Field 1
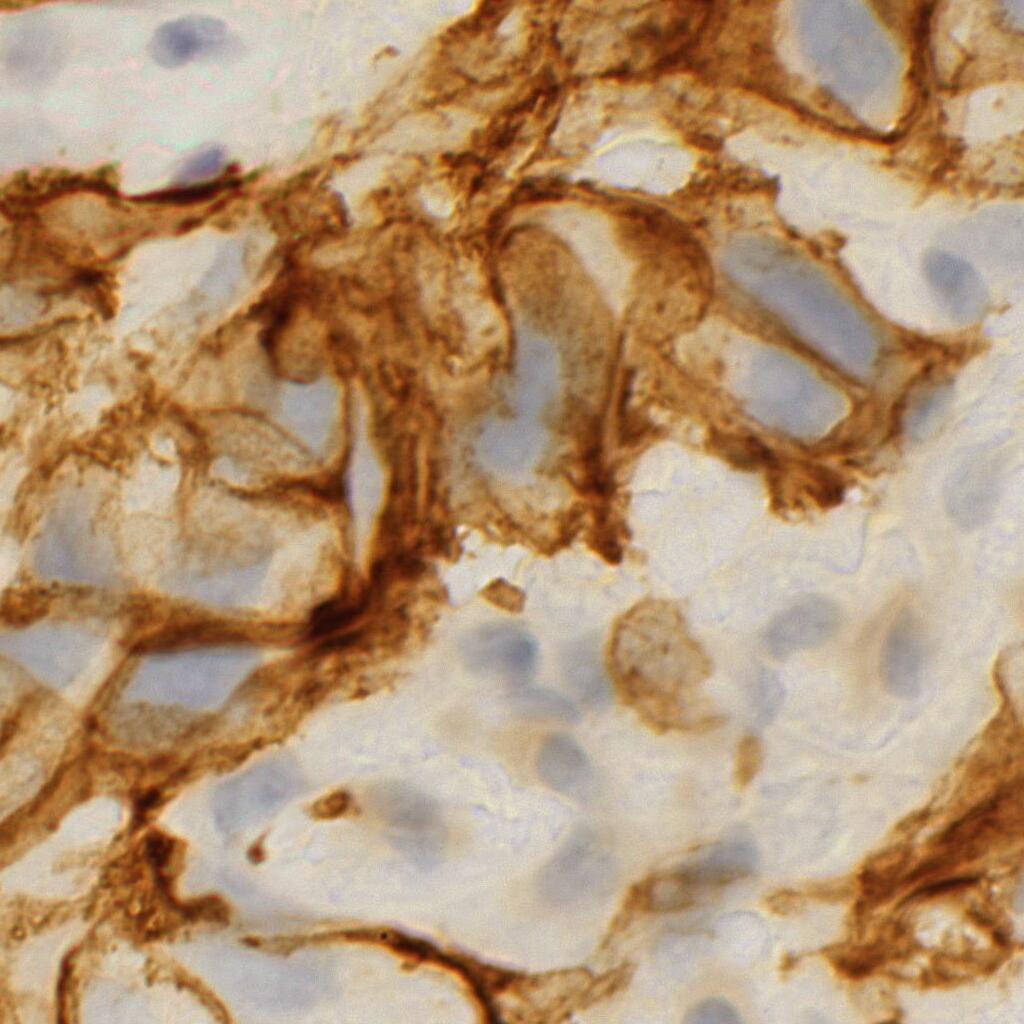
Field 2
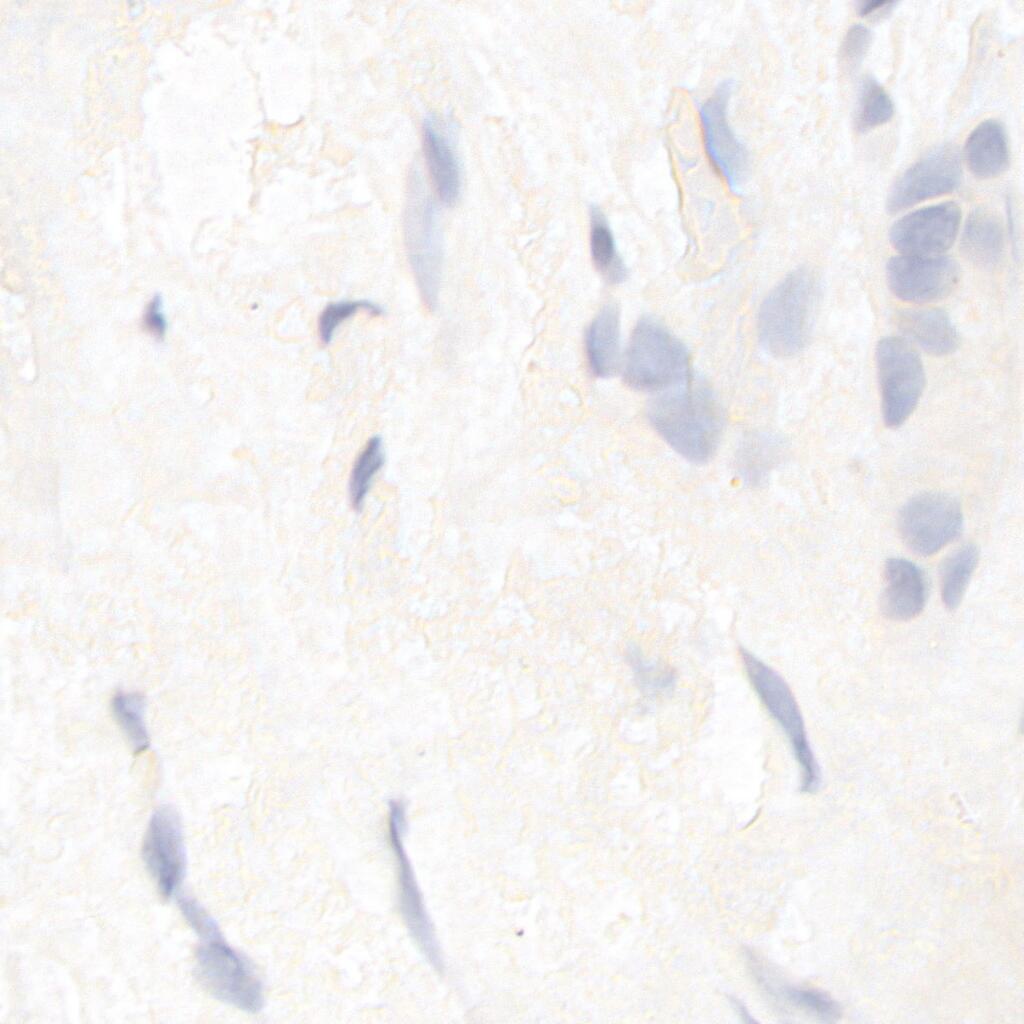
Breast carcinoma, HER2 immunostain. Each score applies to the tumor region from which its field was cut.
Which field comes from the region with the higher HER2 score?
The region of Field 1 (3+) scores higher than the region of Field 2 (0).
Field 1: positive.
Field 2: negative.